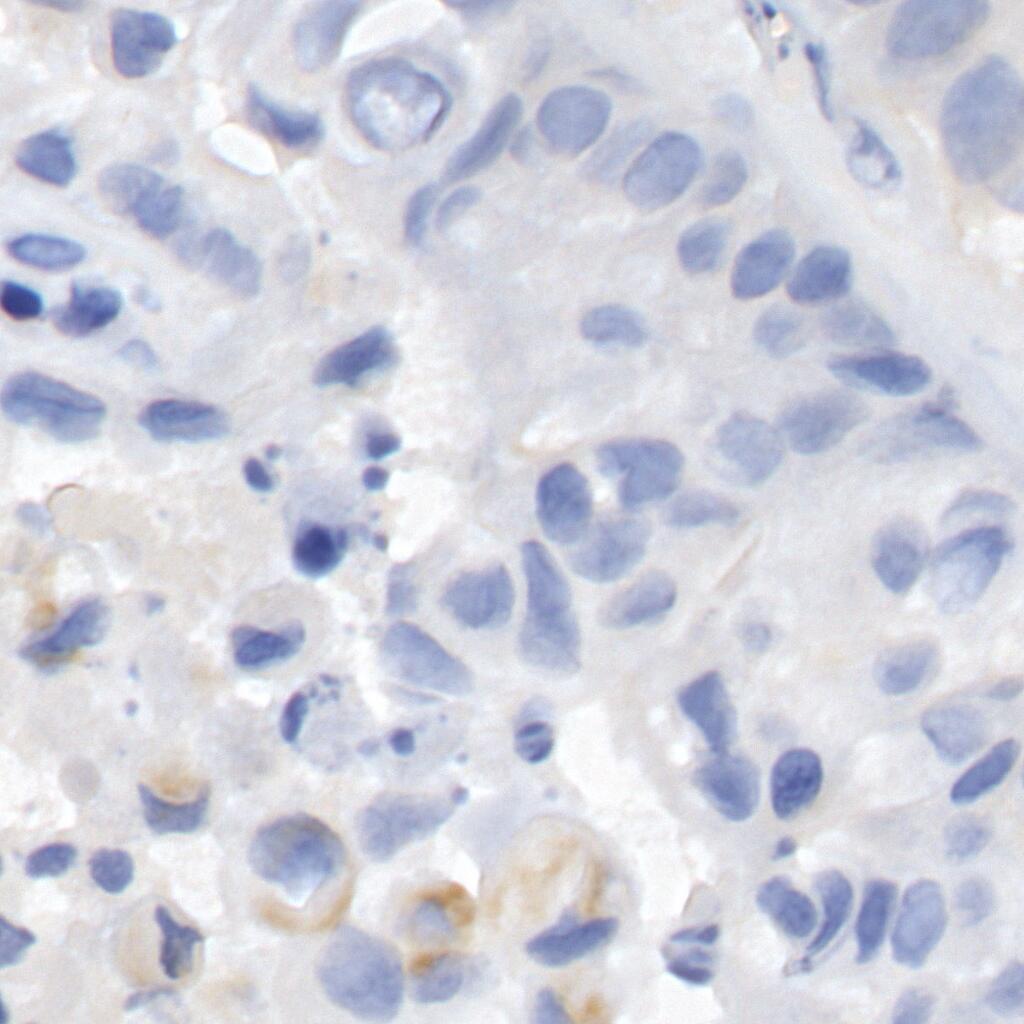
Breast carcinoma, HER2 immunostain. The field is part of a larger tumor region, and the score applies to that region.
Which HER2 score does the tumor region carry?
The region scores 0, which is negative.